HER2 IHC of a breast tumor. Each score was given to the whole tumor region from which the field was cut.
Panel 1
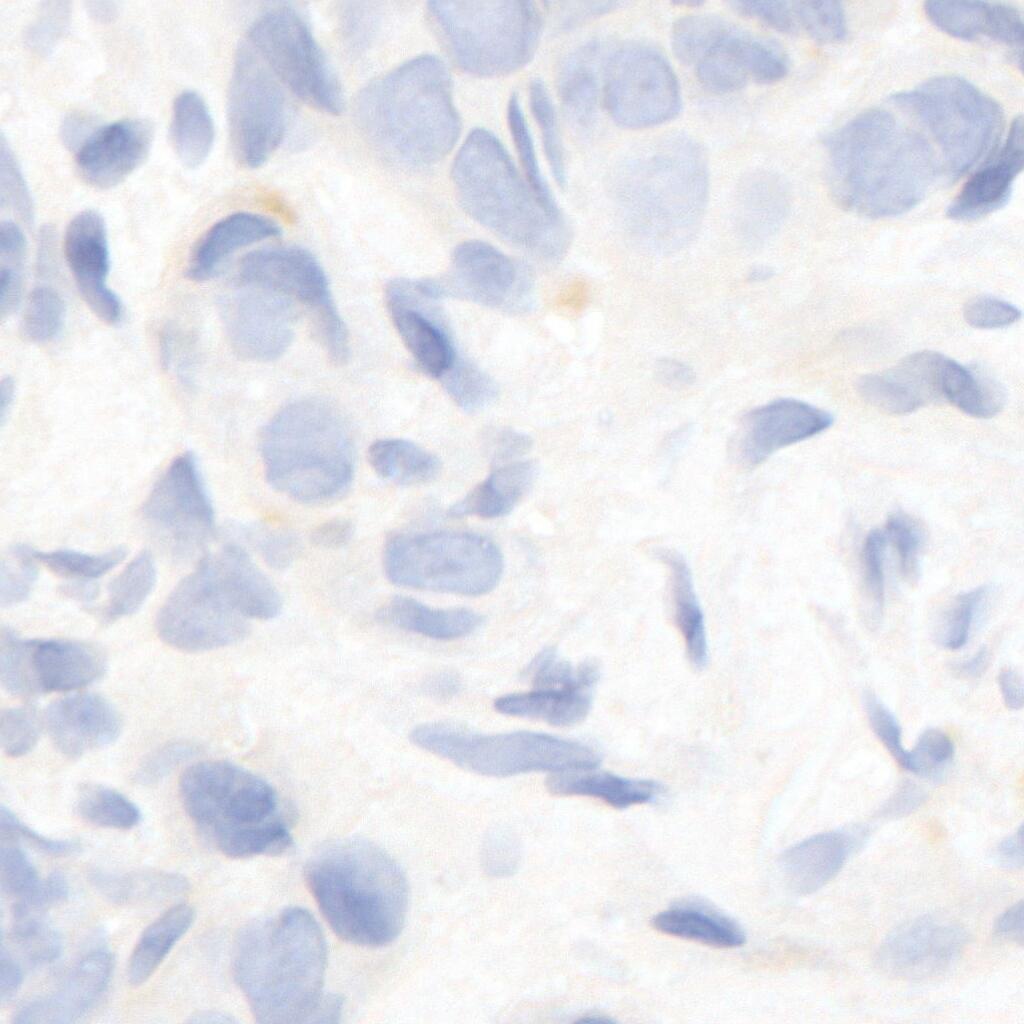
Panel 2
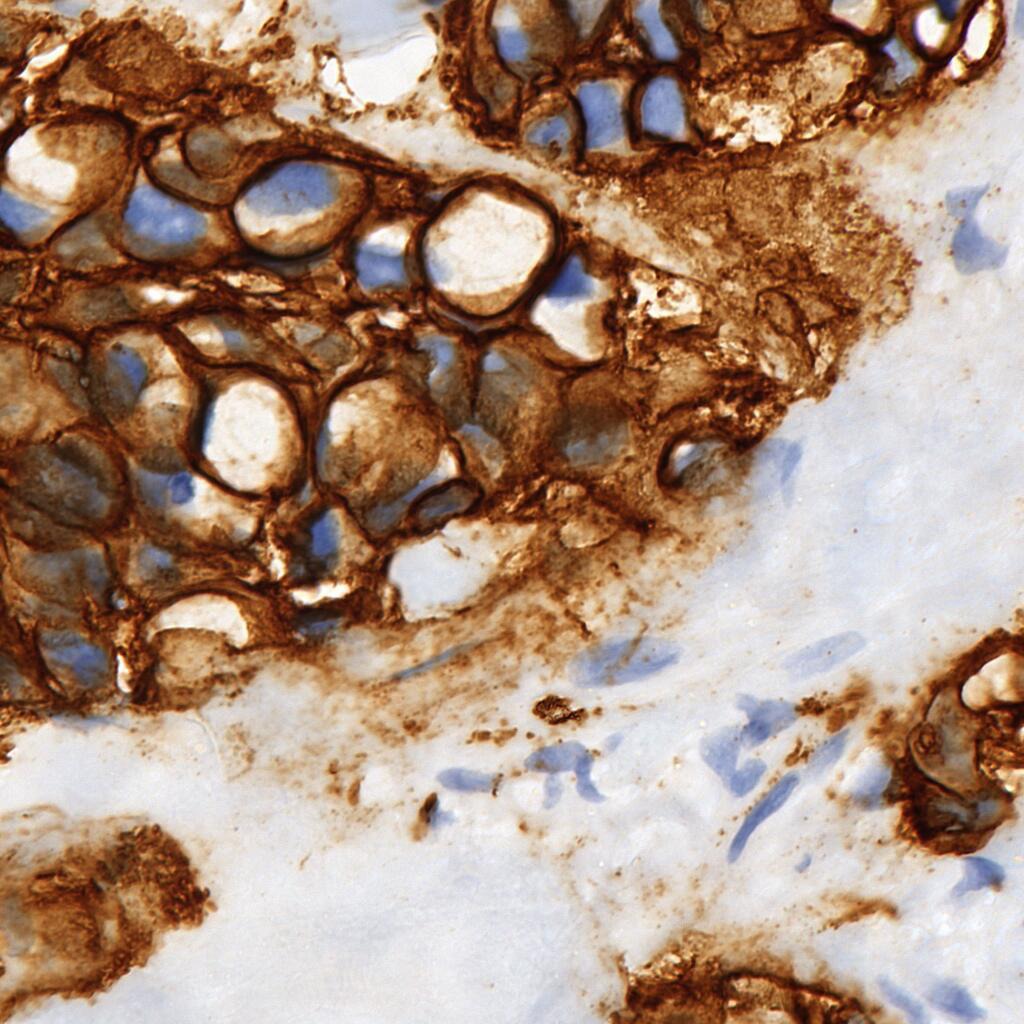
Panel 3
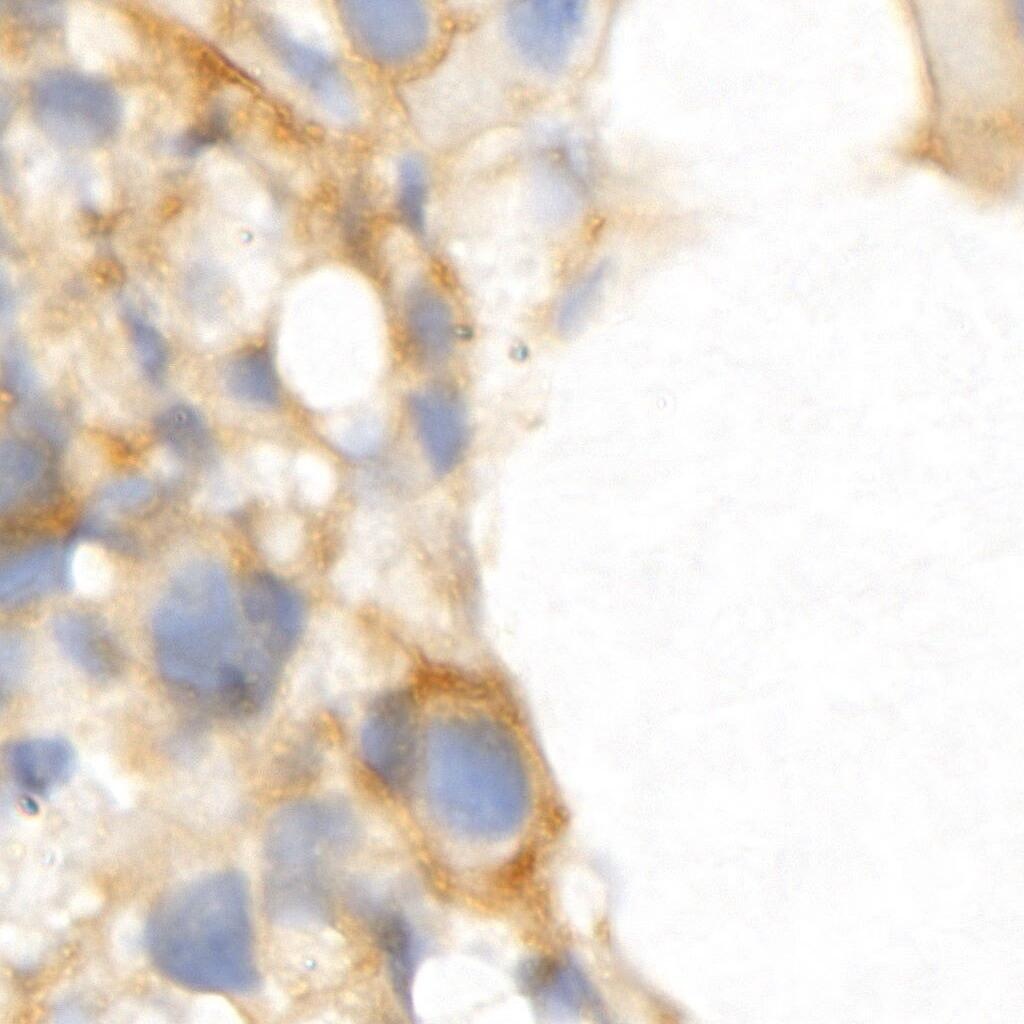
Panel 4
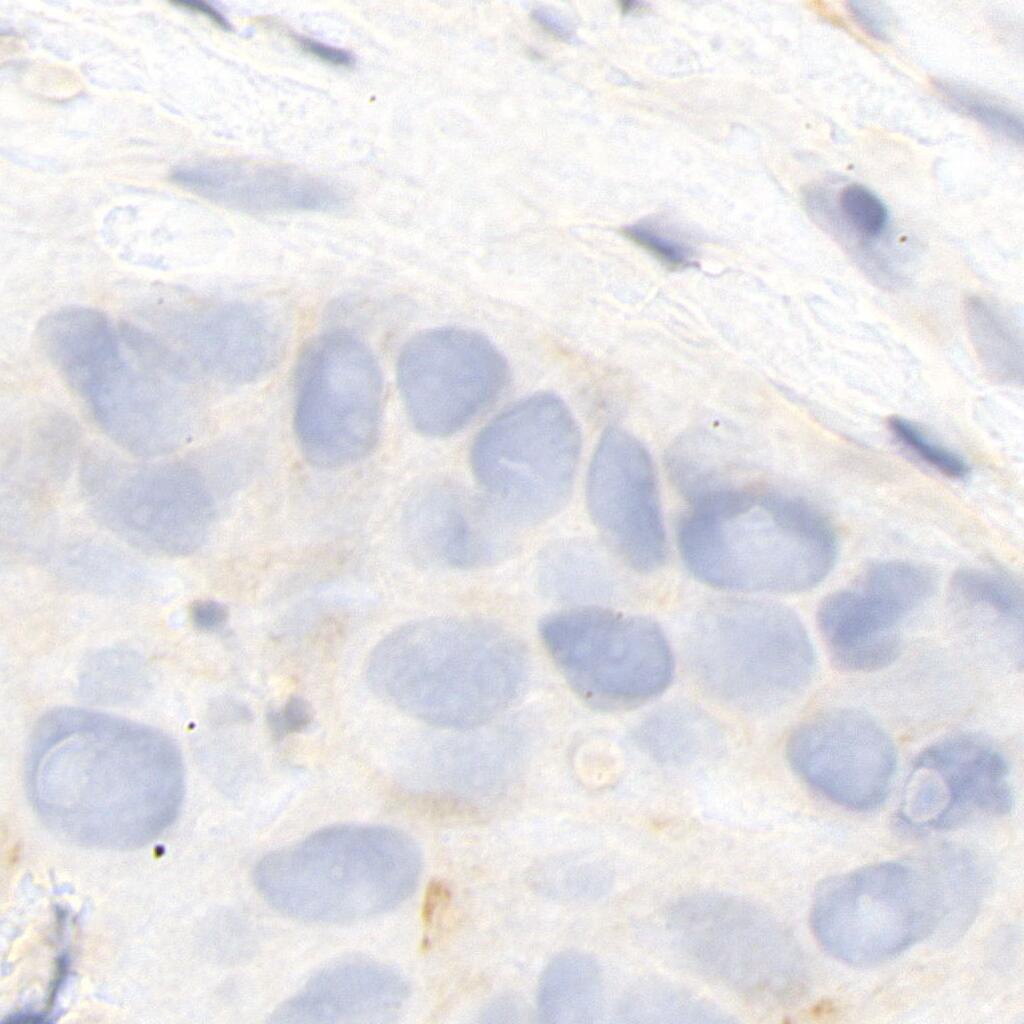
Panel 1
The region is negative for HER2 by immunohistochemistry (score 0).
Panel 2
The region scores 3+, a score defined as intense, complete circumferential membrane staining in over 10% of tumor cells. The result is positive.
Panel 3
The region scores 2+, which is equivocal.
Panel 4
The region scores 0, which is negative.